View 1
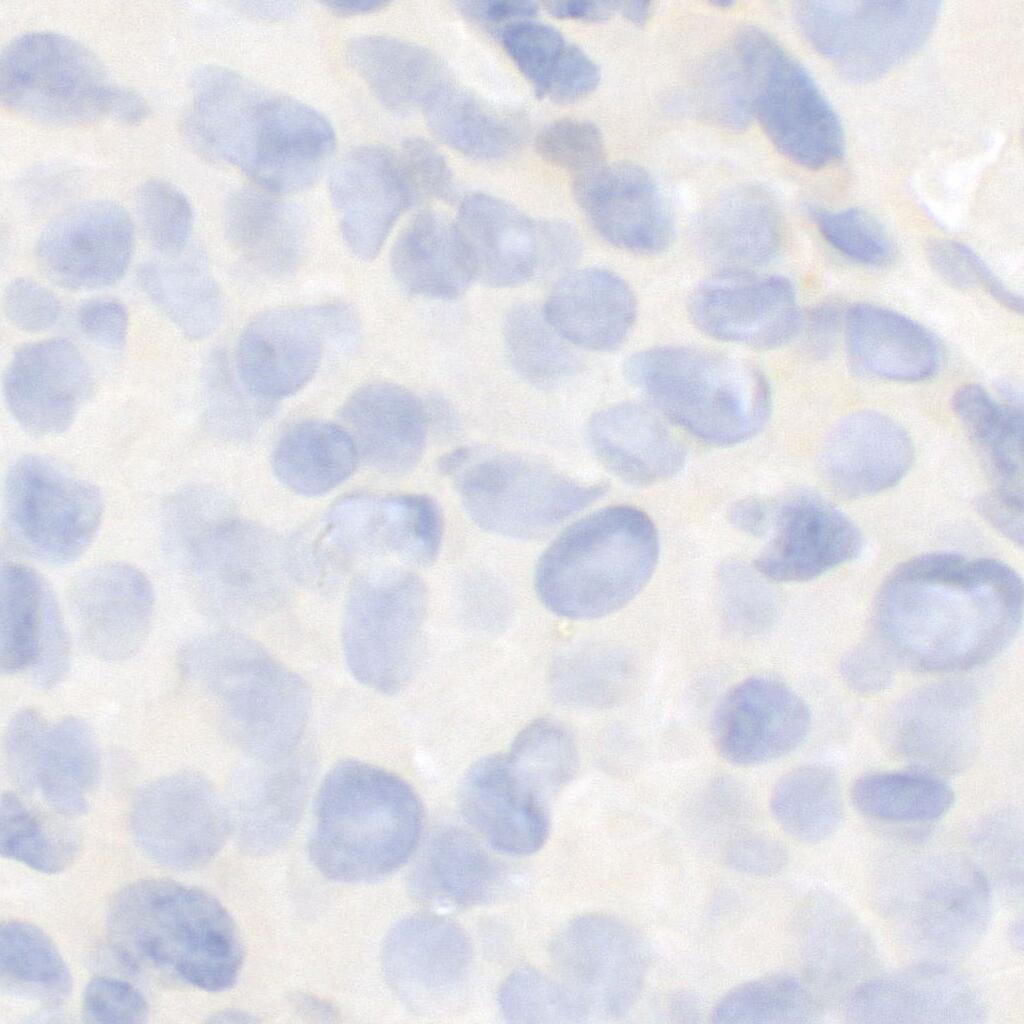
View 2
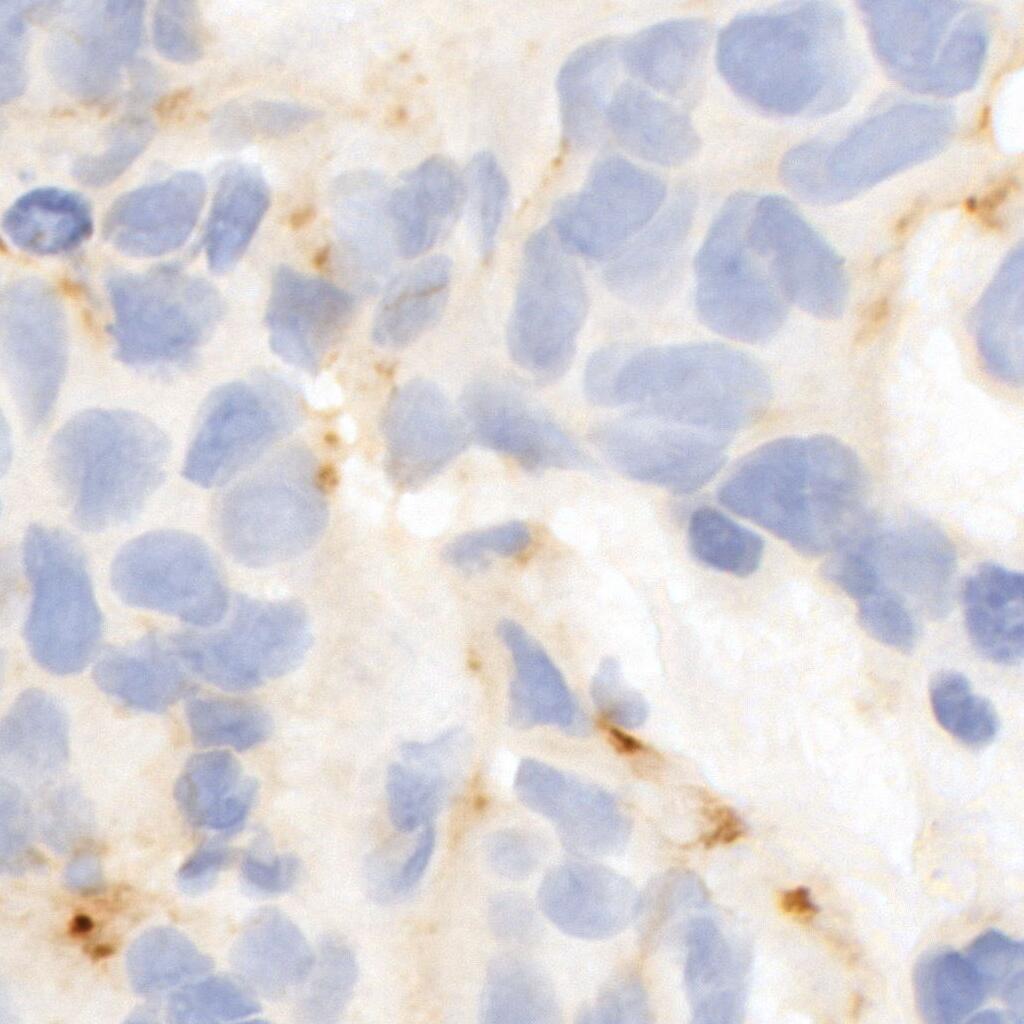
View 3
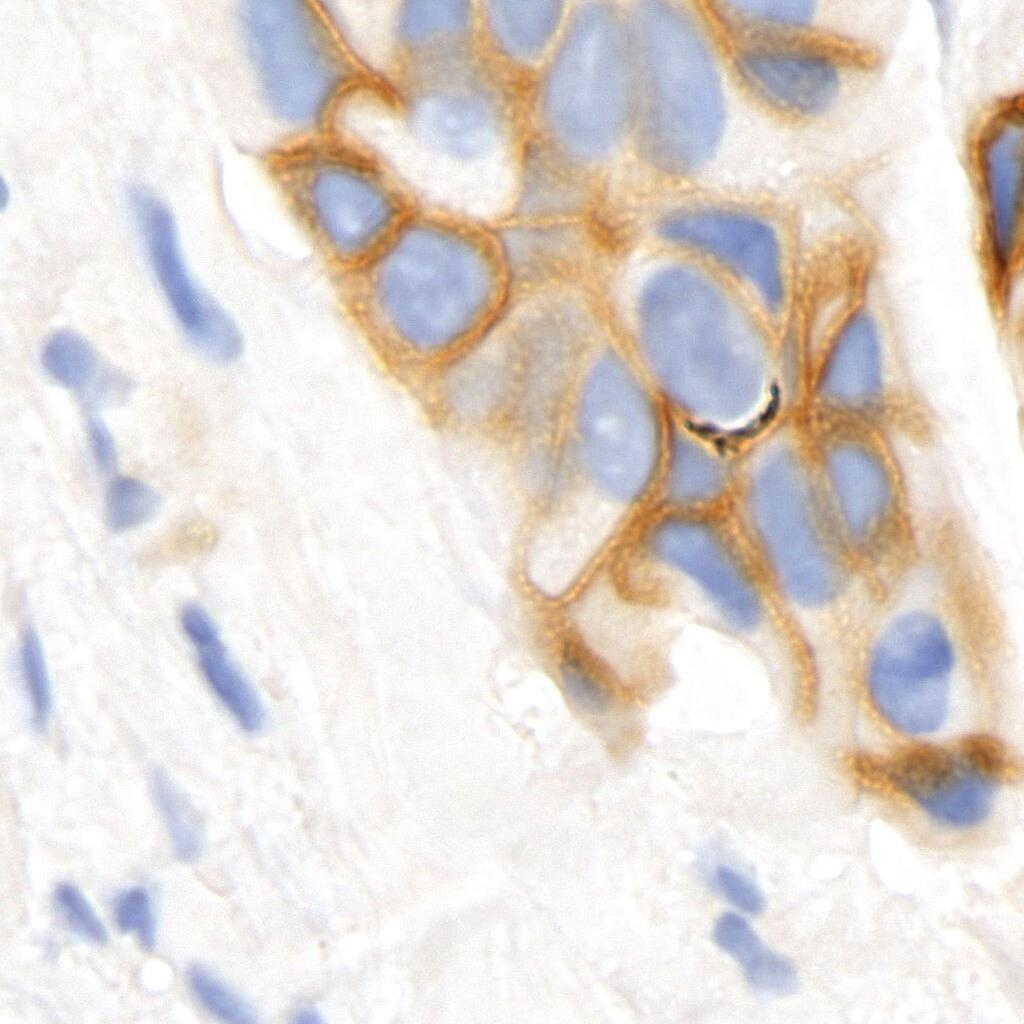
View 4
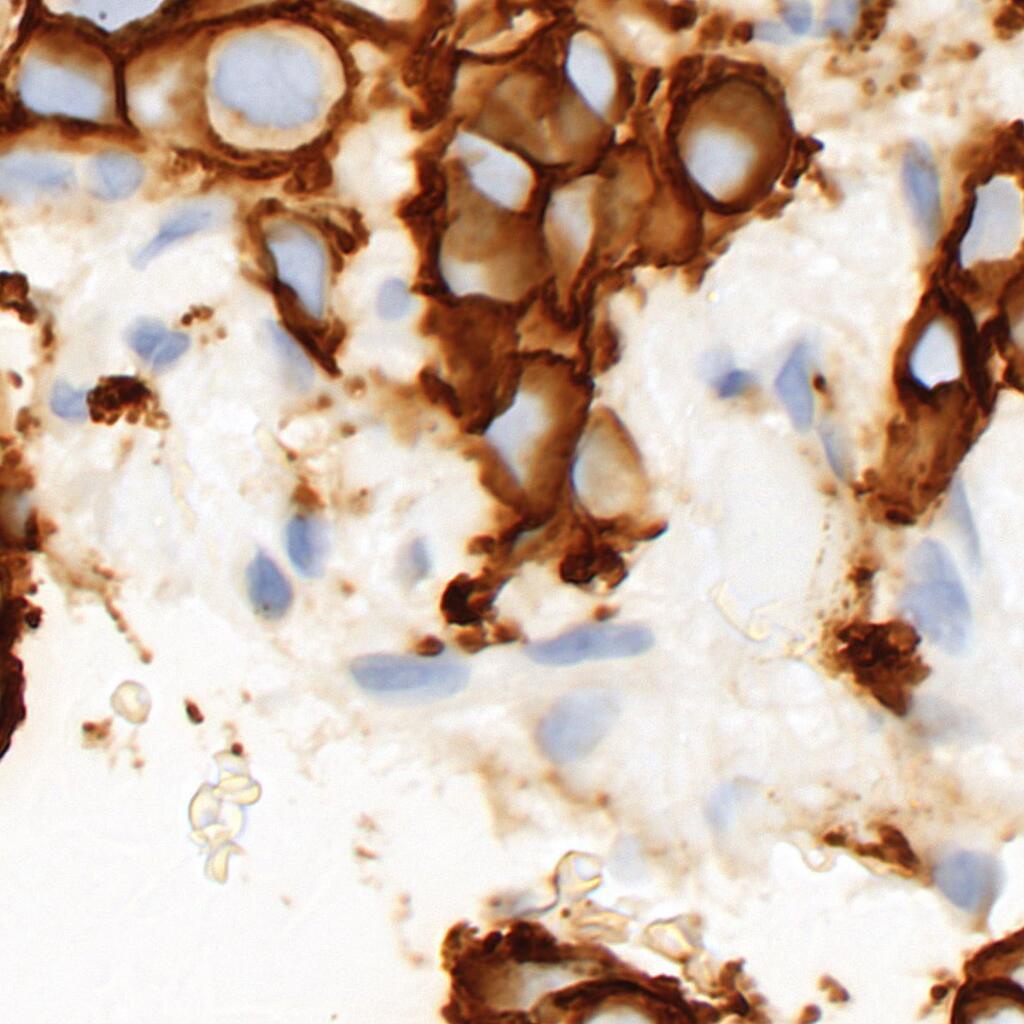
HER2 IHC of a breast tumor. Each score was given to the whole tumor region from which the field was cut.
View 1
IHC score of the tumor region: 0
Interpretation: negative
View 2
IHC score of the tumor region: 1+
Interpretation: negative
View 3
IHC score of the tumor region: 2+
Interpretation: equivocal
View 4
HER2 score of the region: 3+
Interpretation: positive